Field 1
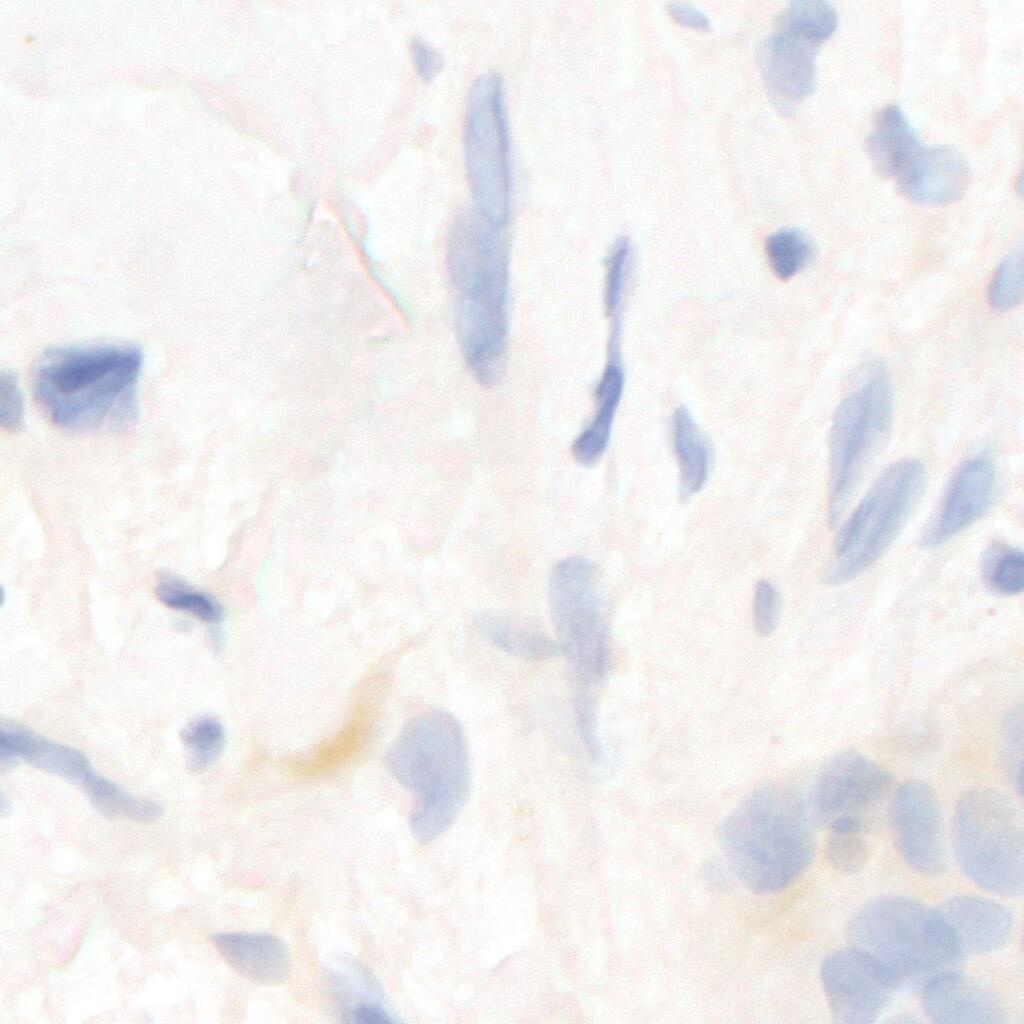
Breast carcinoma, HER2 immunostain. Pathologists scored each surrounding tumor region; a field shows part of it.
Region's HER2 IHC score: 0
Interpretation: negative
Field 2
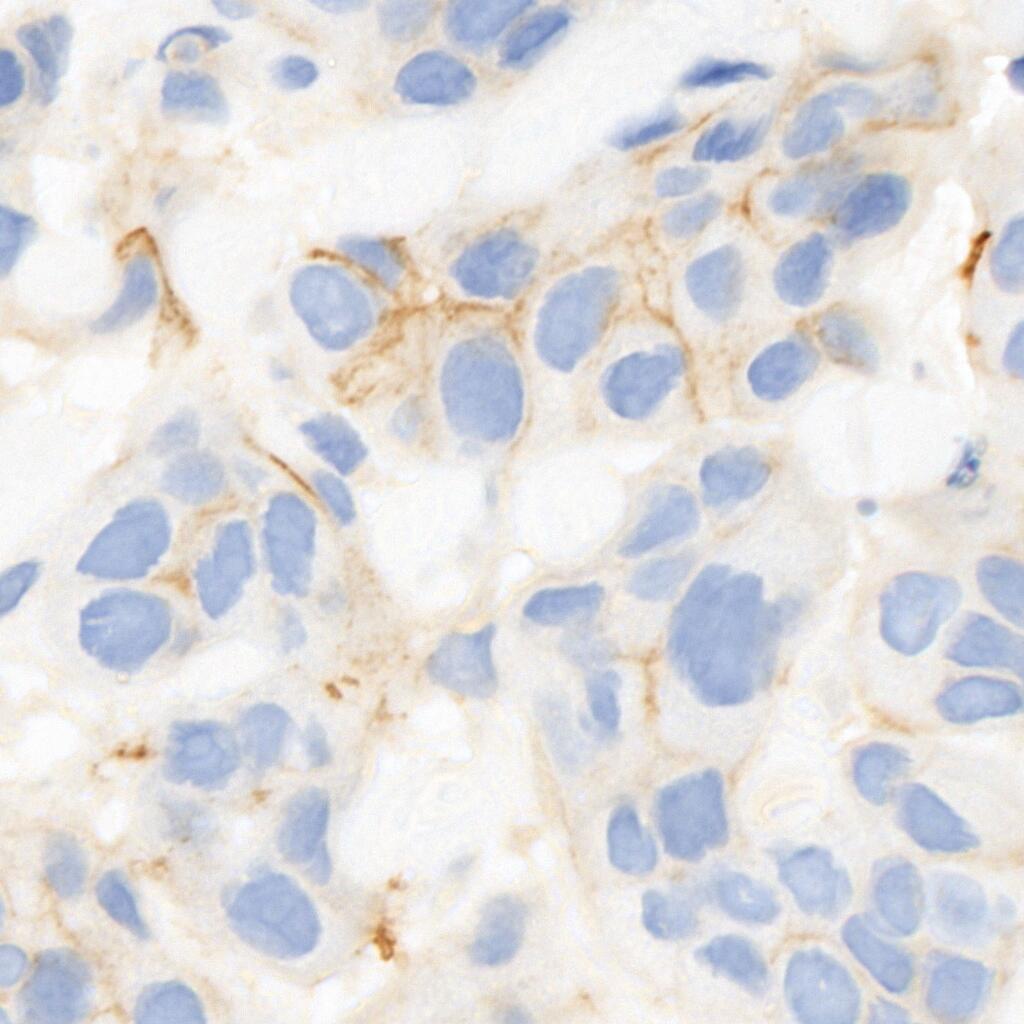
IHC score of the tumor region: 1+
Interpretation: negative
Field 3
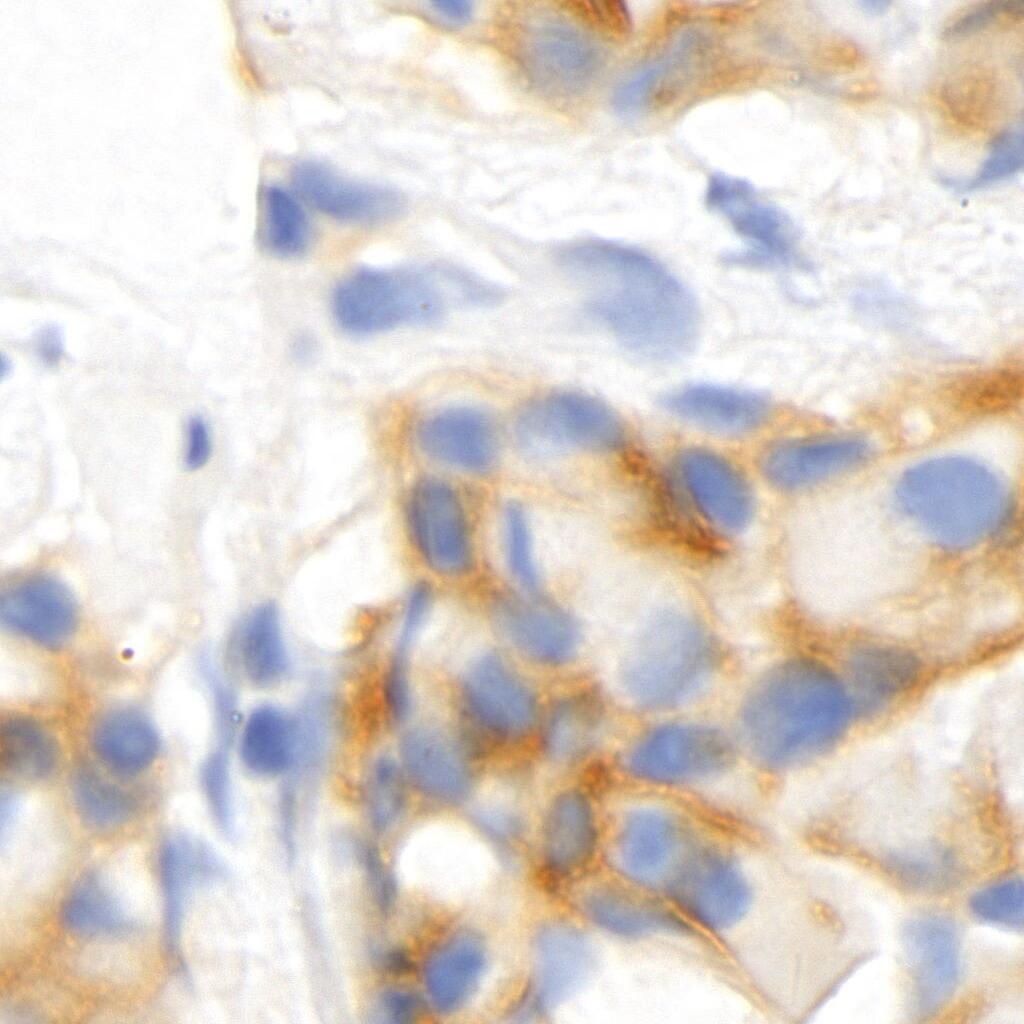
Region's HER2 IHC score: 2+
Interpretation: equivocal
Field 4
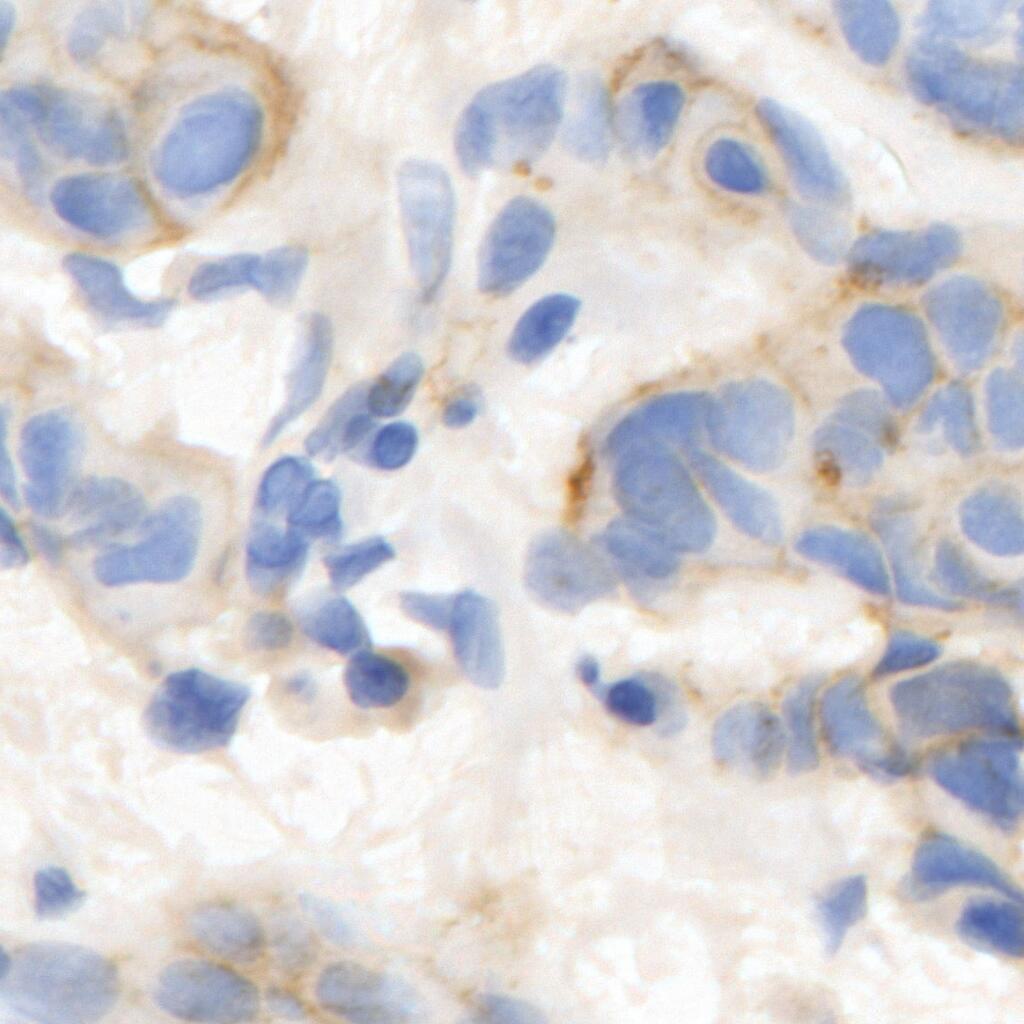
HER2 score of the region: 1+
Interpretation: negative